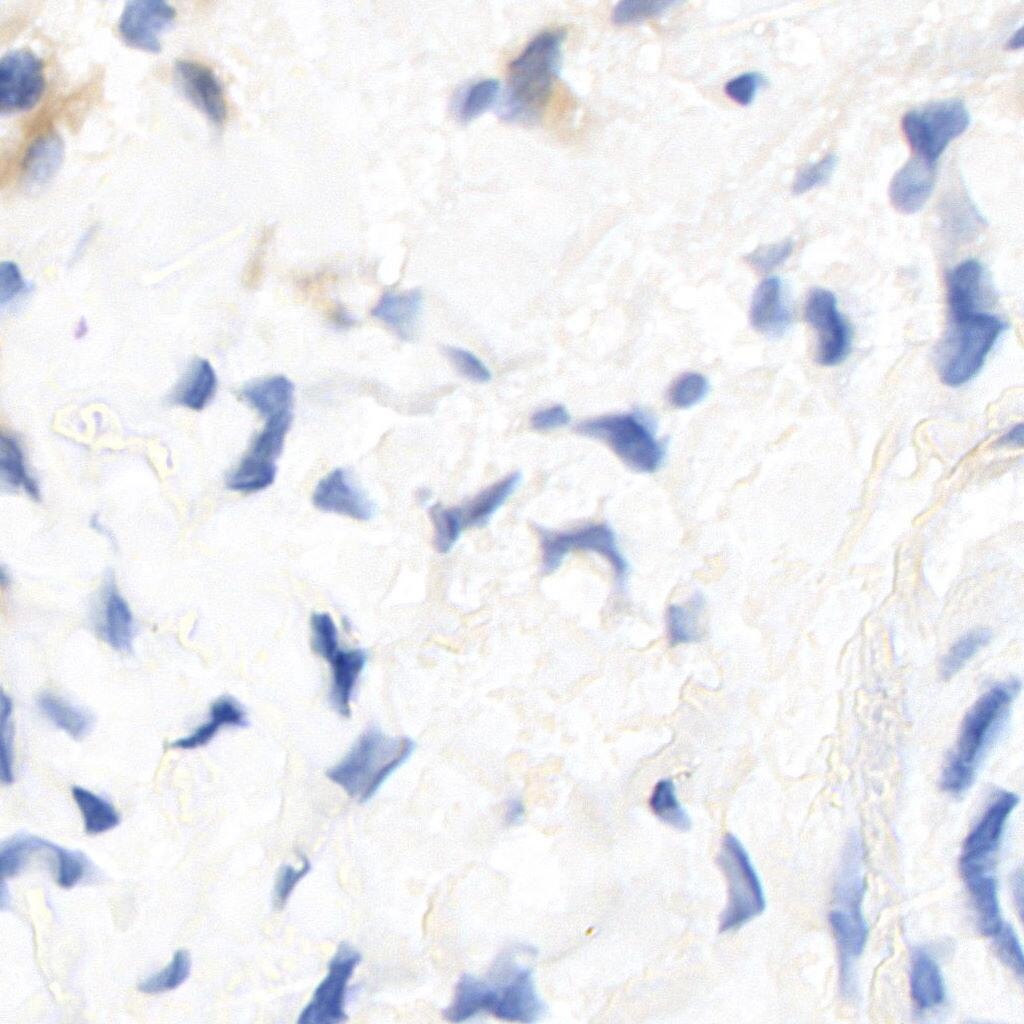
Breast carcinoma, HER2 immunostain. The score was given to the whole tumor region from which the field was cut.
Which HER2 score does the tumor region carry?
Region's HER2 IHC score: 0 (negative).